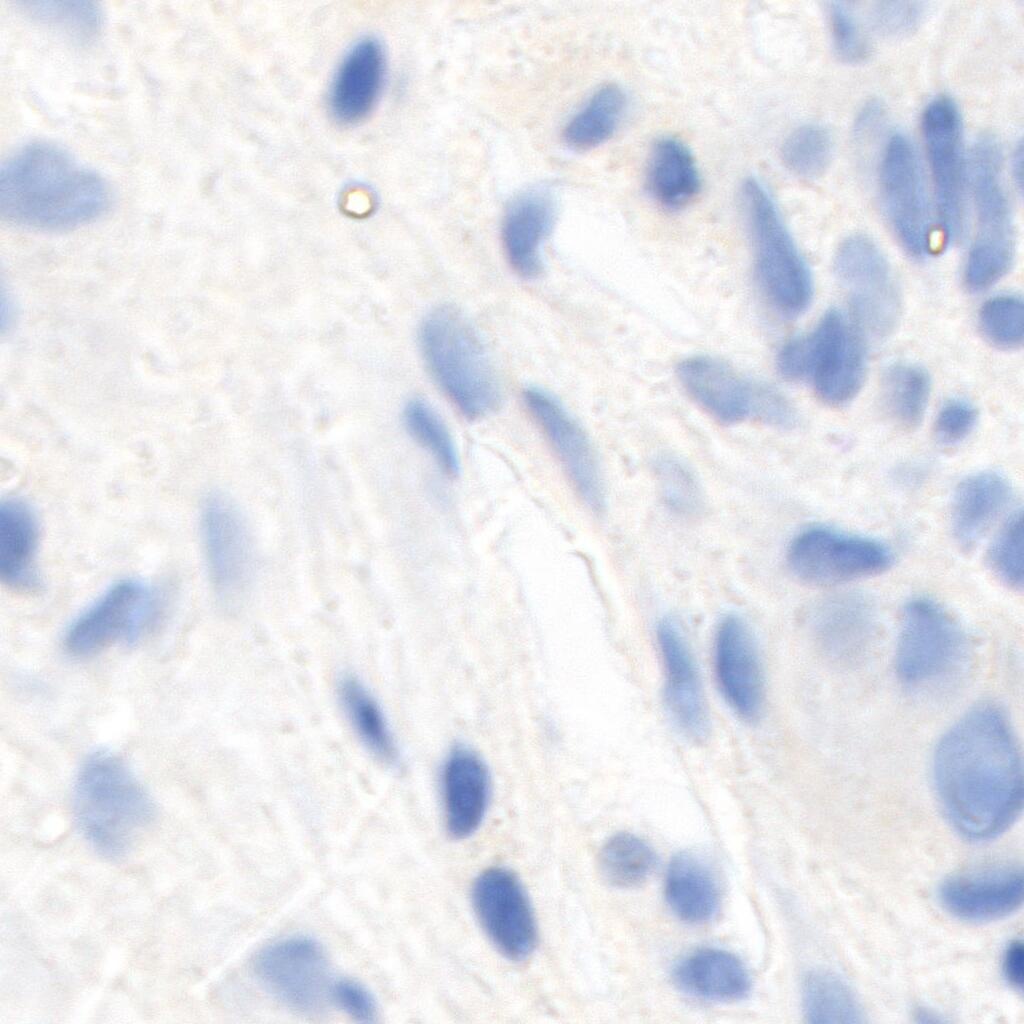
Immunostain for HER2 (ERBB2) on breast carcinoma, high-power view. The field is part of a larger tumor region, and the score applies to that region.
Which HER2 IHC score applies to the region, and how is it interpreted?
The region is negative for HER2 by immunohistochemistry (score 0).